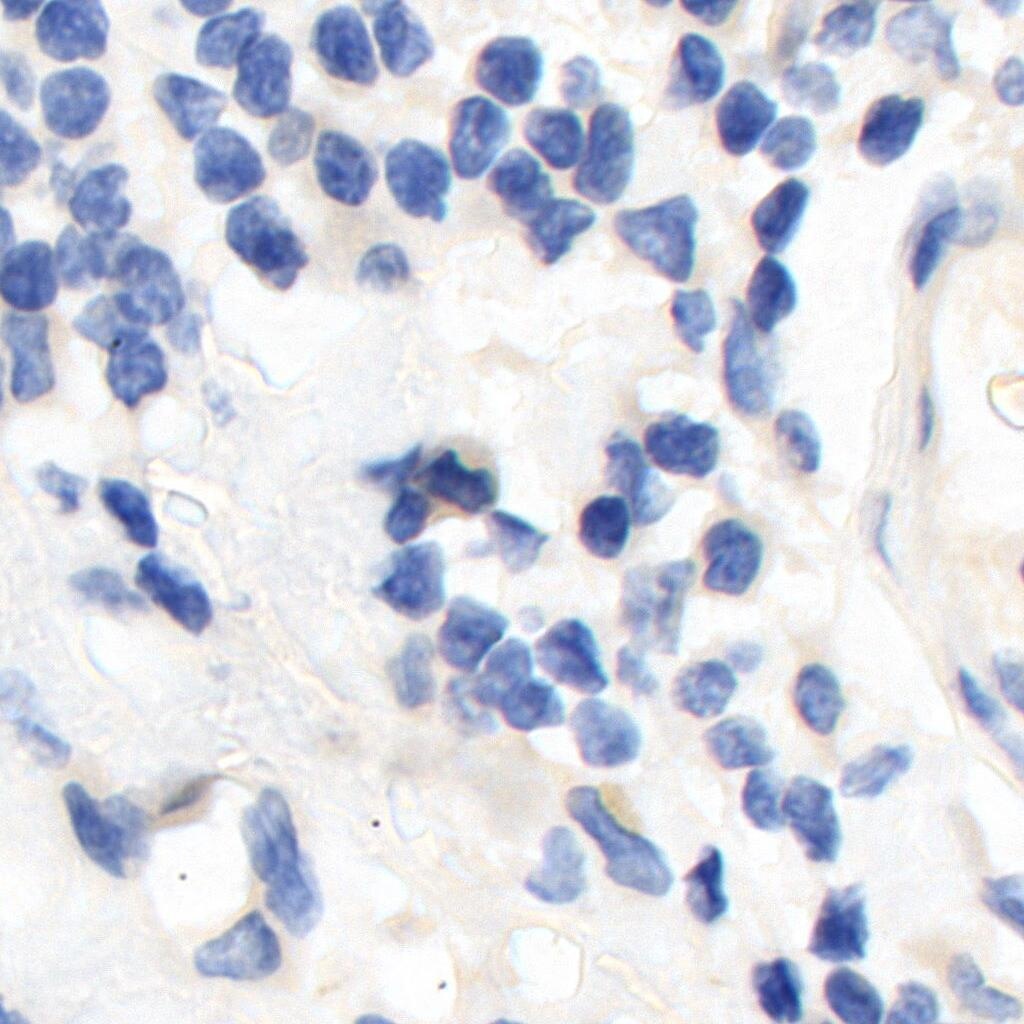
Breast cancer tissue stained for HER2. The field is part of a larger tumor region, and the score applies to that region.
HER2 score of the region: 0, negative.